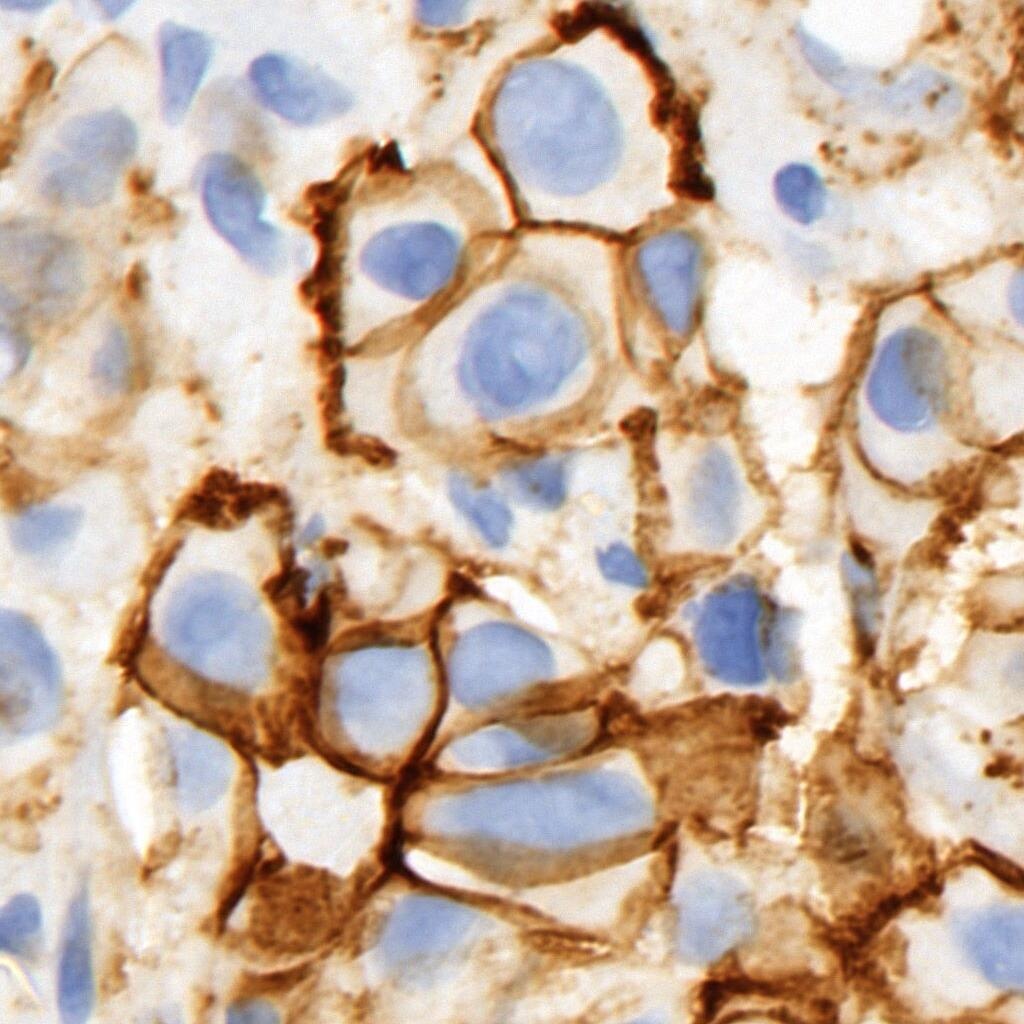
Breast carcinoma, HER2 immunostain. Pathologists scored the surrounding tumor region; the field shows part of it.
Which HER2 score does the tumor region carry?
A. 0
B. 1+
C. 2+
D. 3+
C. 2+